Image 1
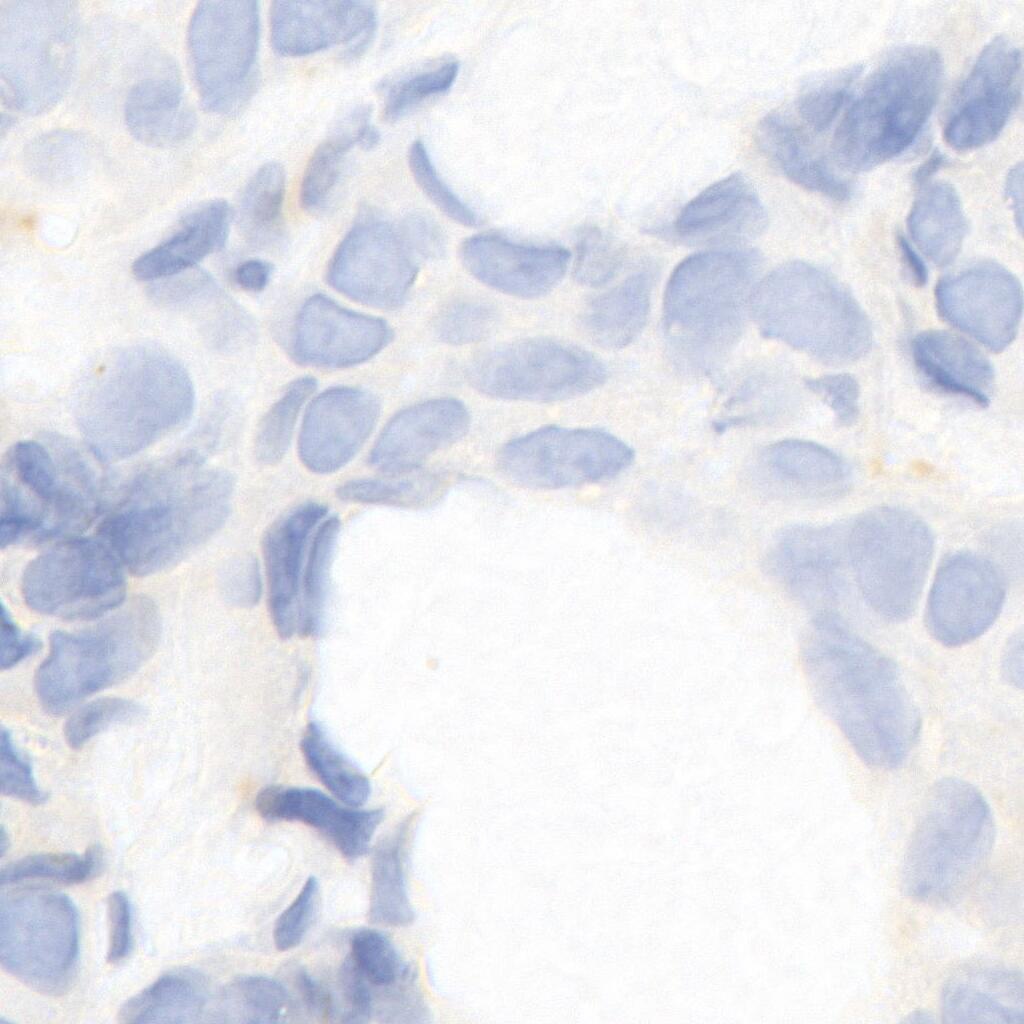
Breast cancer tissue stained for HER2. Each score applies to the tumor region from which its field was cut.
Region's HER2 IHC score: 0
Interpretation: negative
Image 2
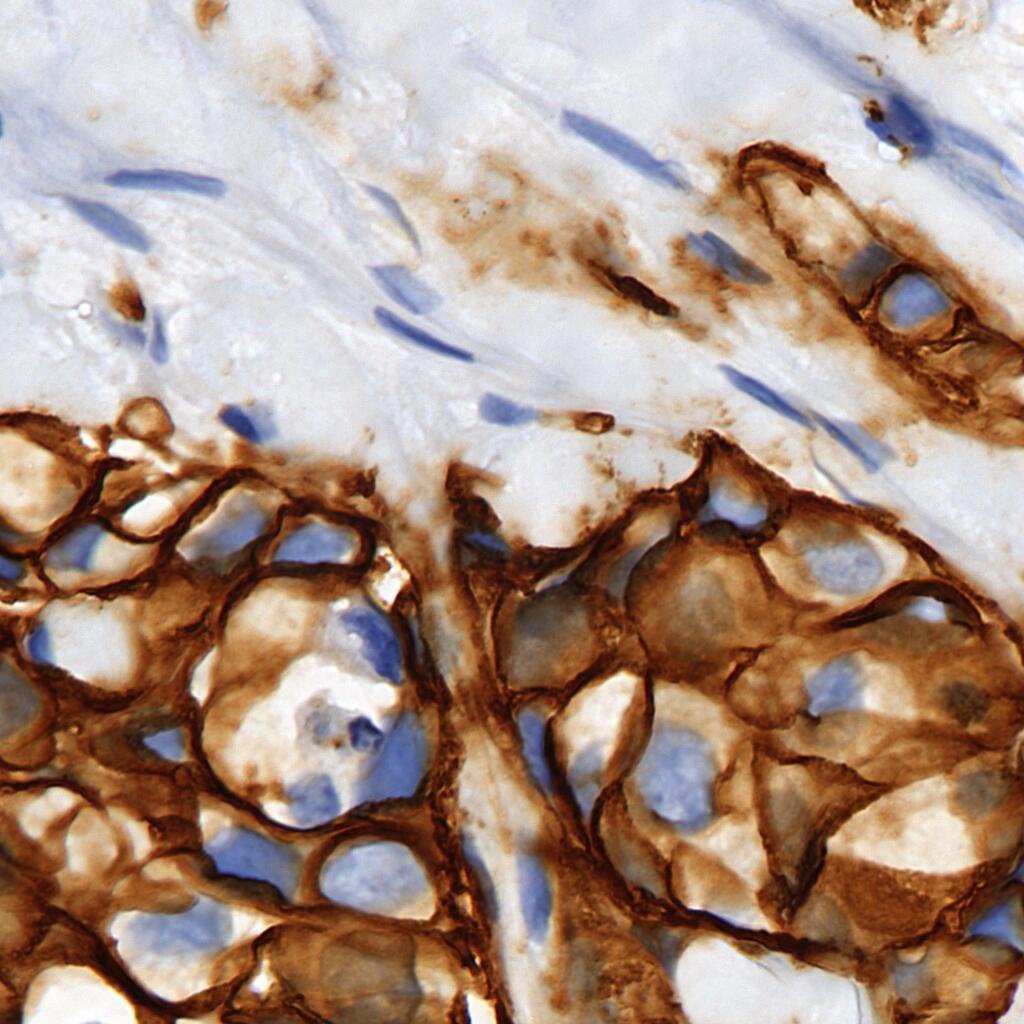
IHC score of the tumor region: 3+
Interpretation: positive